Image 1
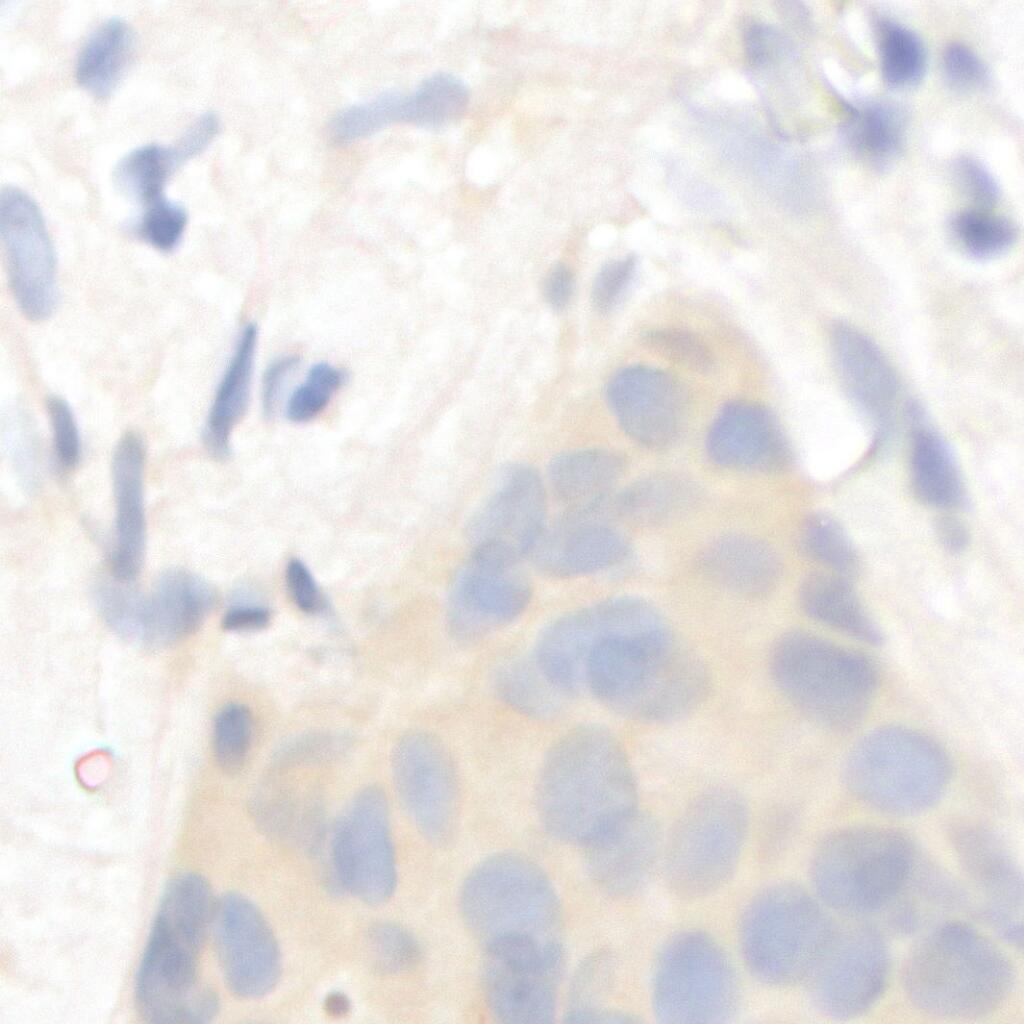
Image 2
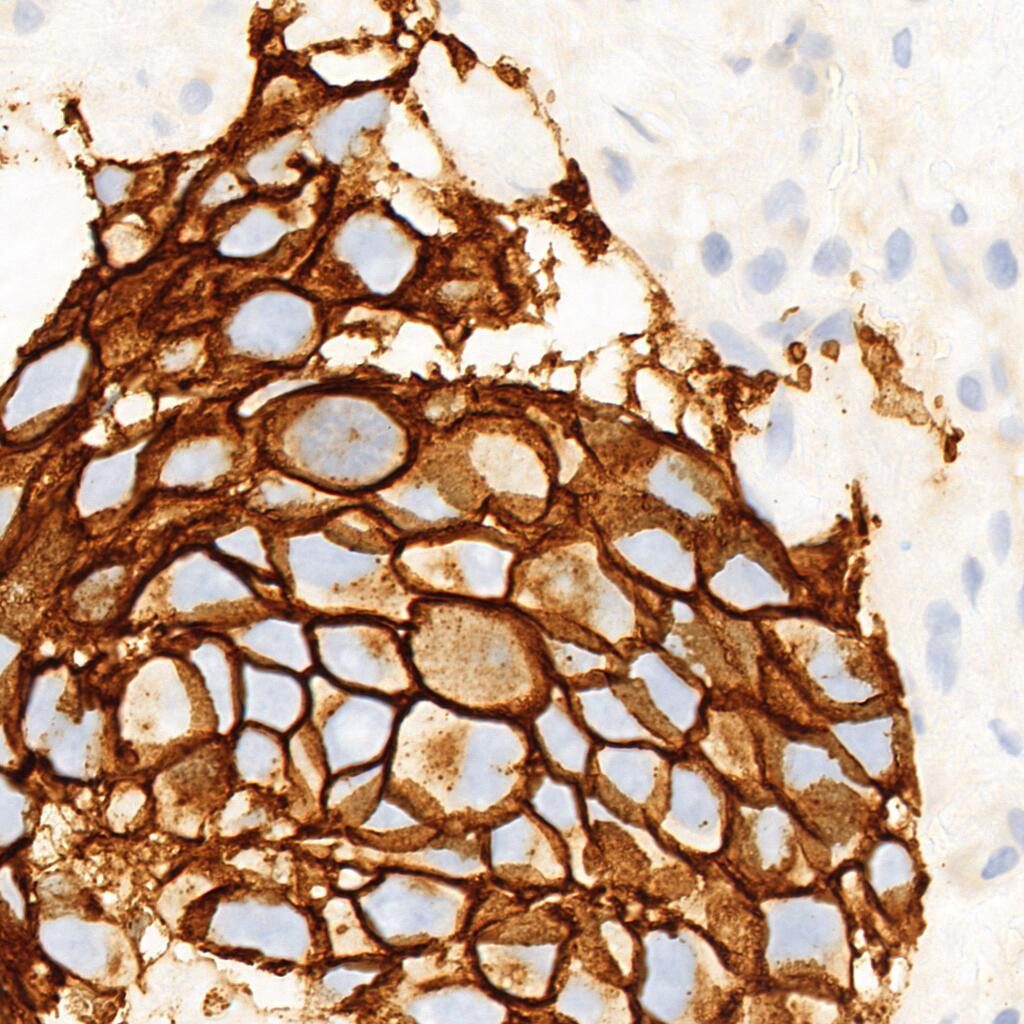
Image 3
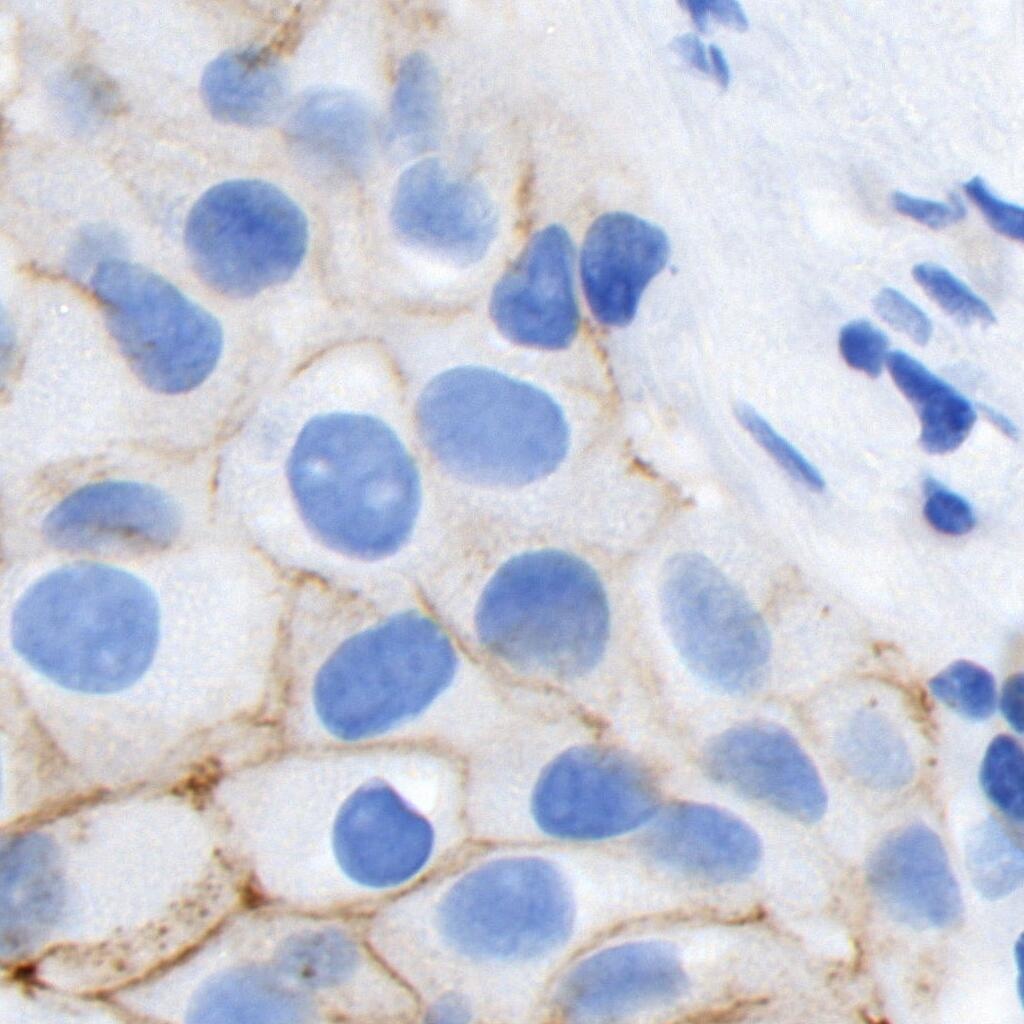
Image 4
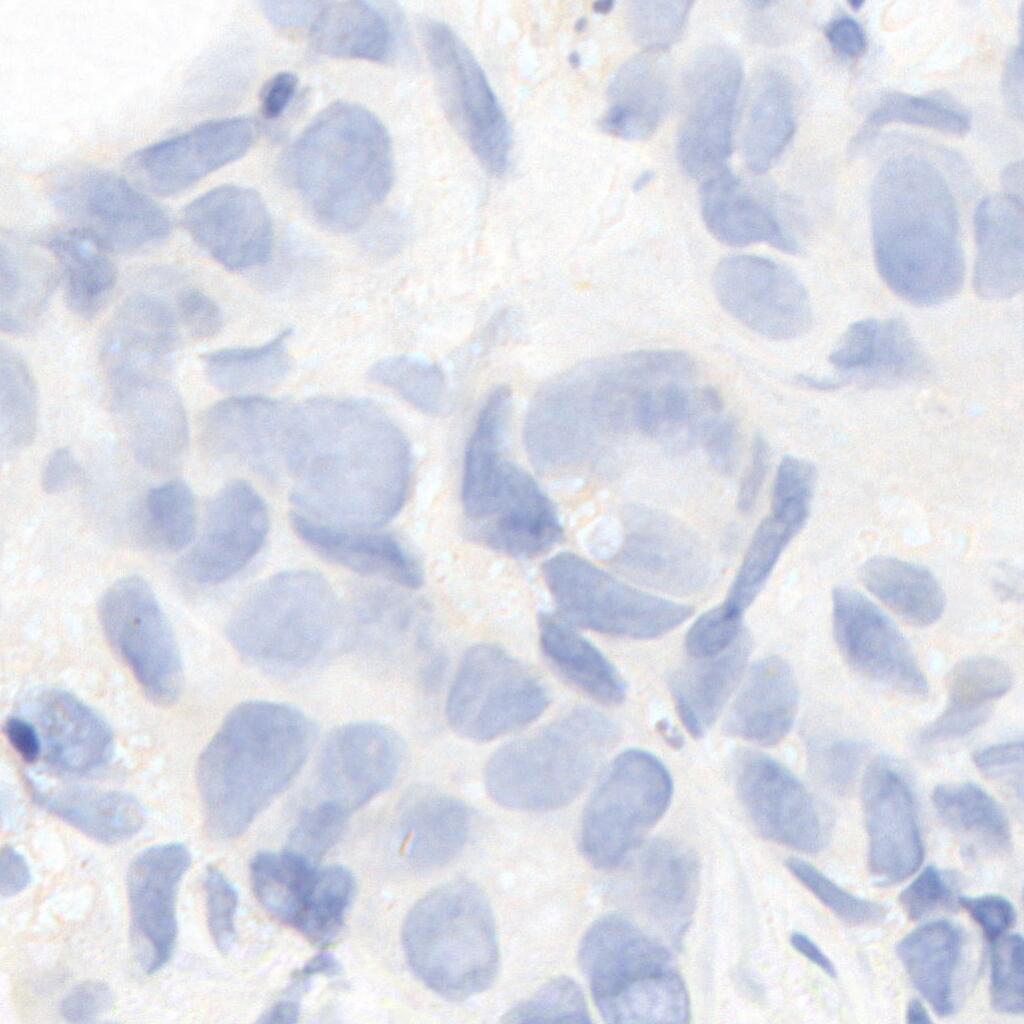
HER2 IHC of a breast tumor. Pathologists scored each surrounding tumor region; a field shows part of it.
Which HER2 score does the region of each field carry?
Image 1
The region is negative for HER2 by immunohistochemistry (score 0). A patient's HER2 score is read over the whole tumor, not one field.
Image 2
The region is positive for HER2 by immunohistochemistry (score 3+).
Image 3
The region is equivocal for HER2 by immunohistochemistry (score 2+).
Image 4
IHC score of the tumor region: 0 (negative).